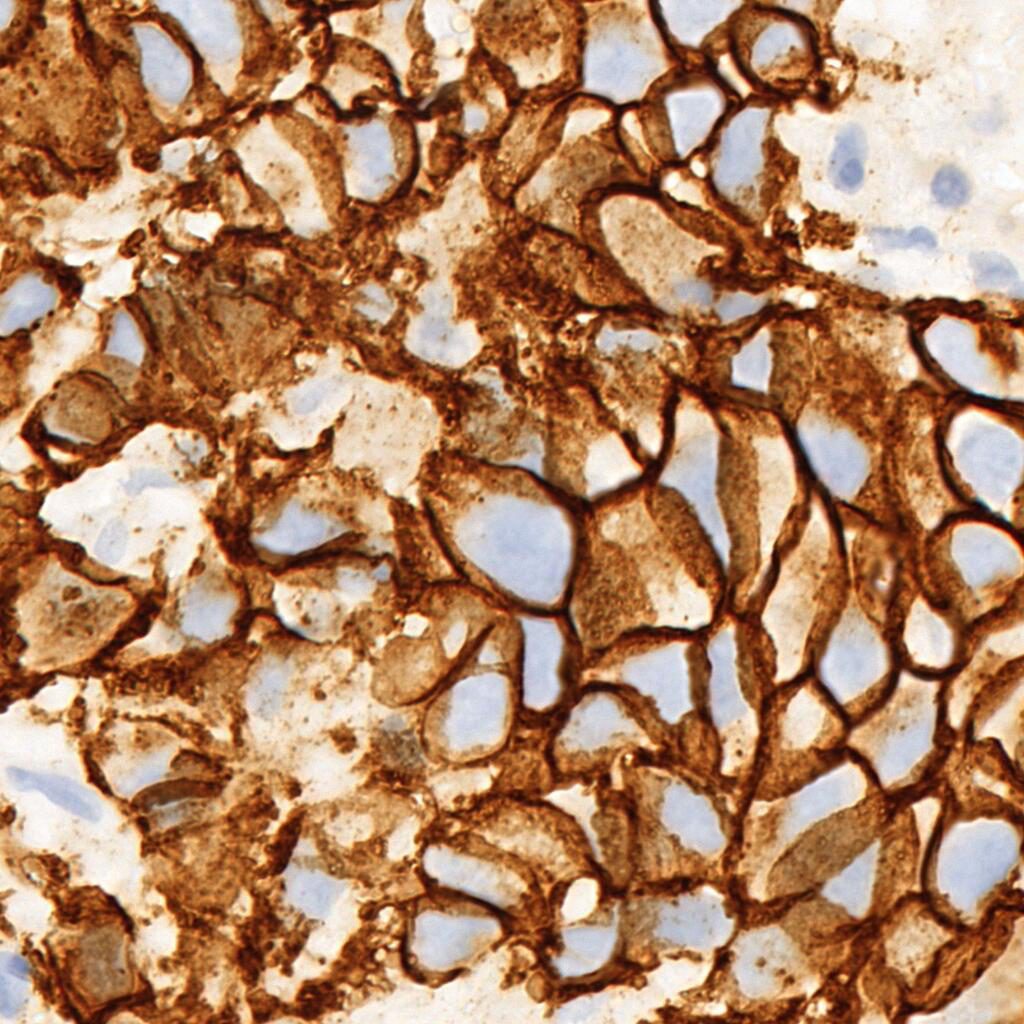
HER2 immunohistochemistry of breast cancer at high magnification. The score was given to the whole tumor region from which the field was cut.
The region is positive for HER2 by immunohistochemistry (score 3+).